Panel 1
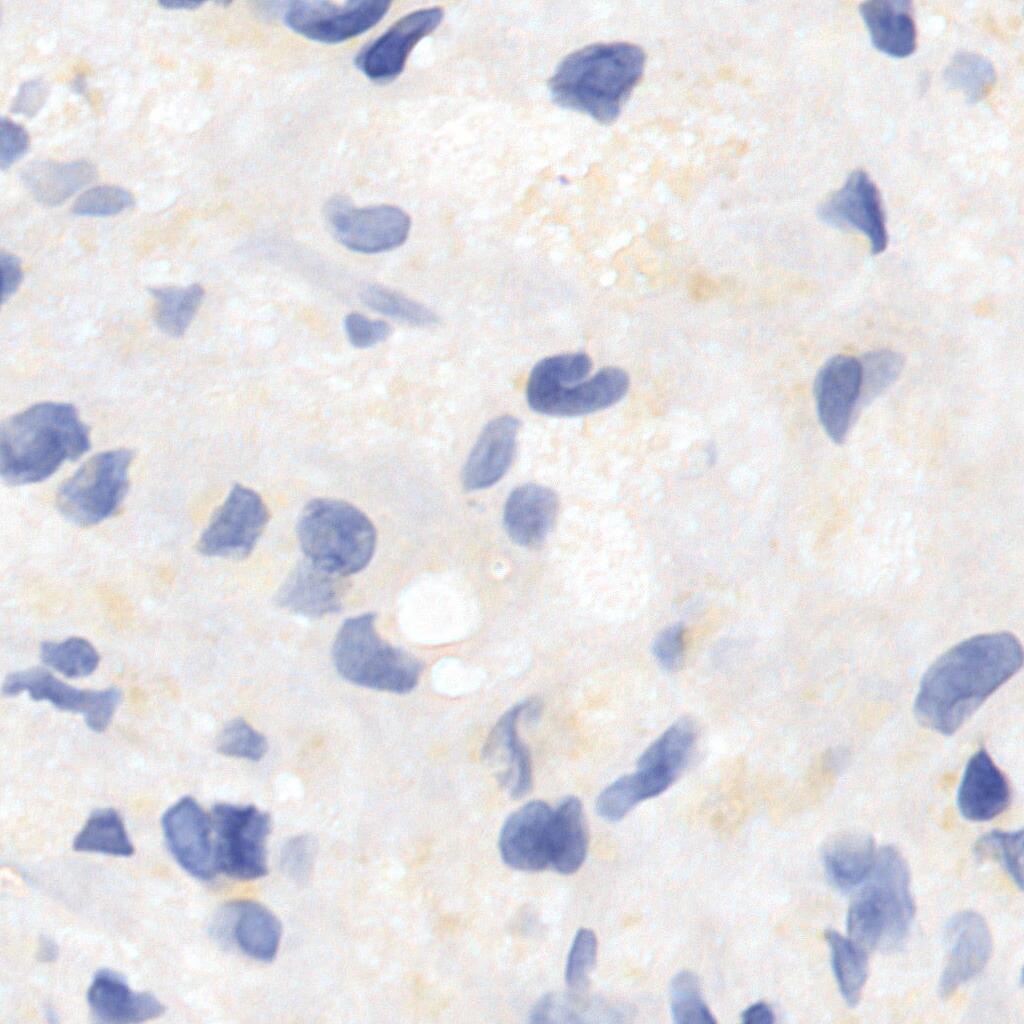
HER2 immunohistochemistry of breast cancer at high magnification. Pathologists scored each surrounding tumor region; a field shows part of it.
Region's HER2 IHC score: 0, negative.
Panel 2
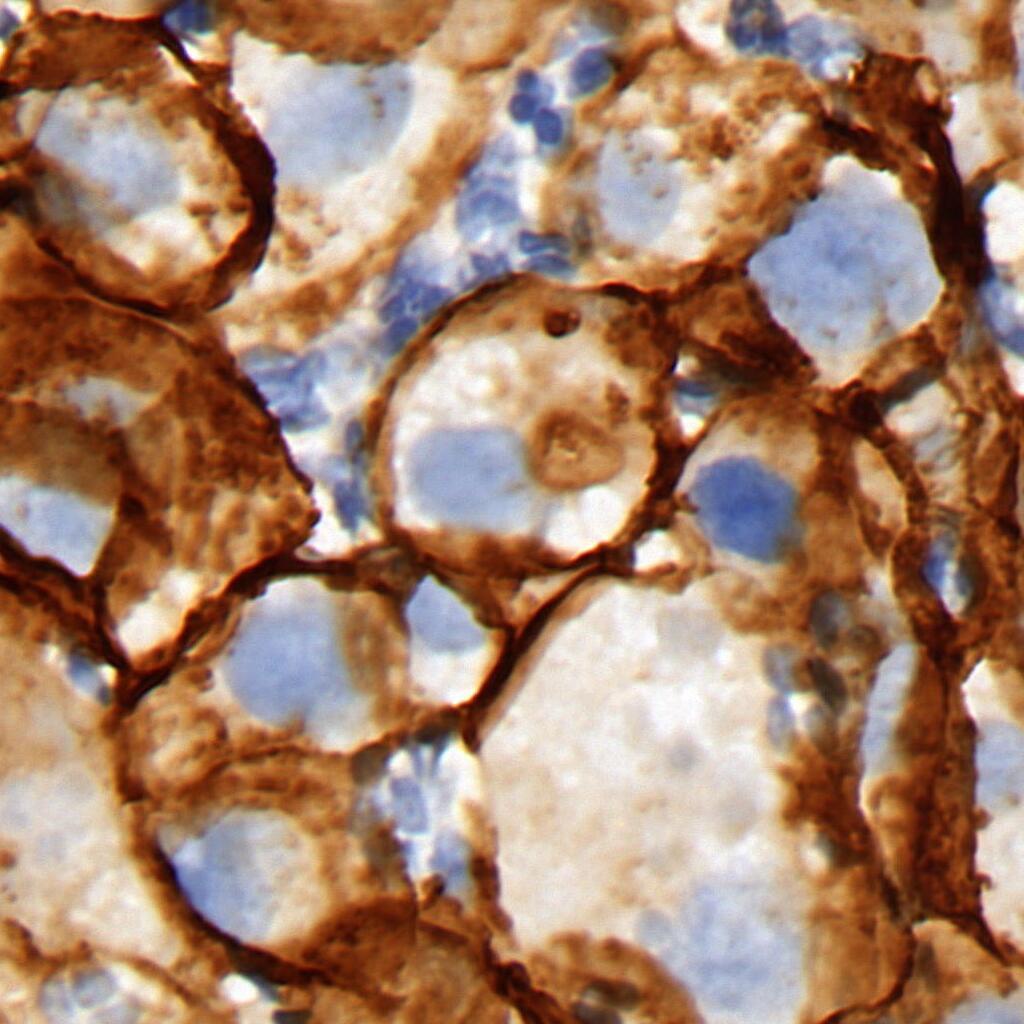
Region's HER2 IHC score: 3+ (positive).